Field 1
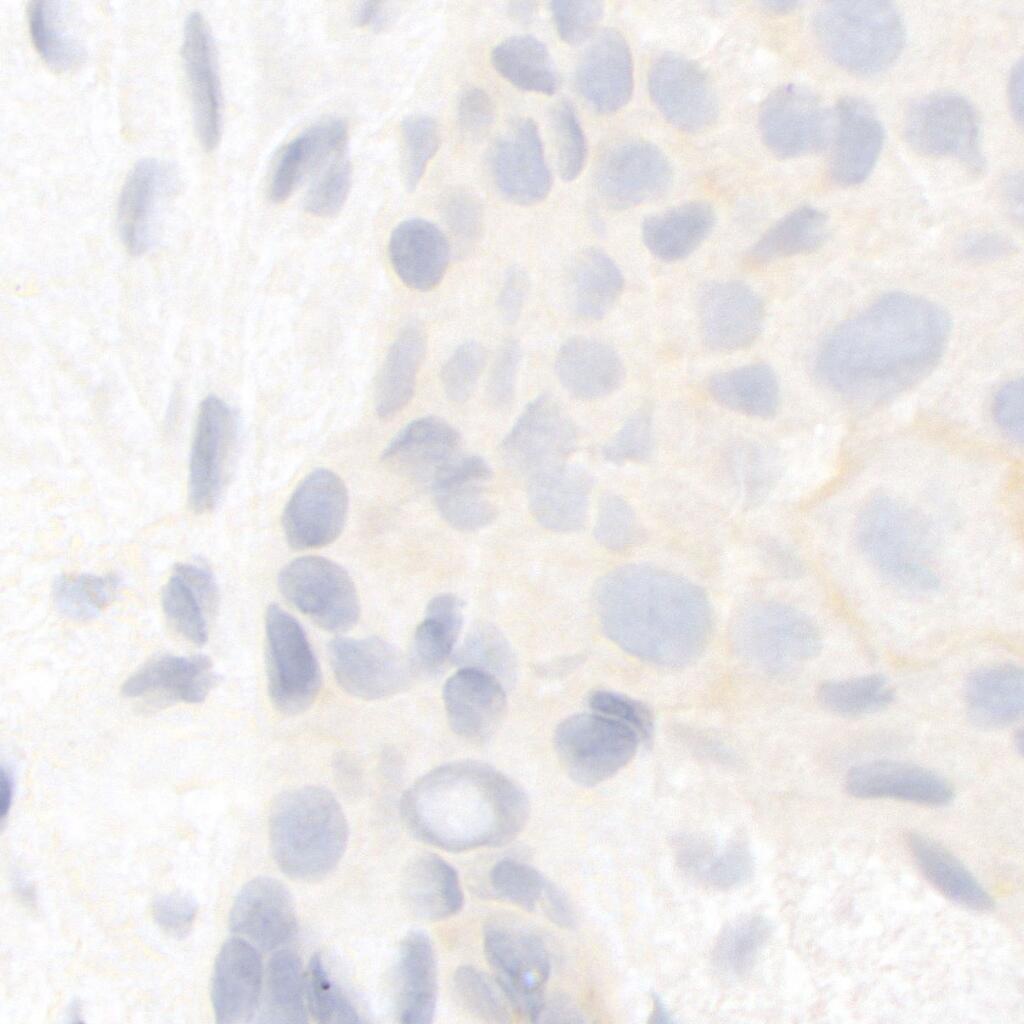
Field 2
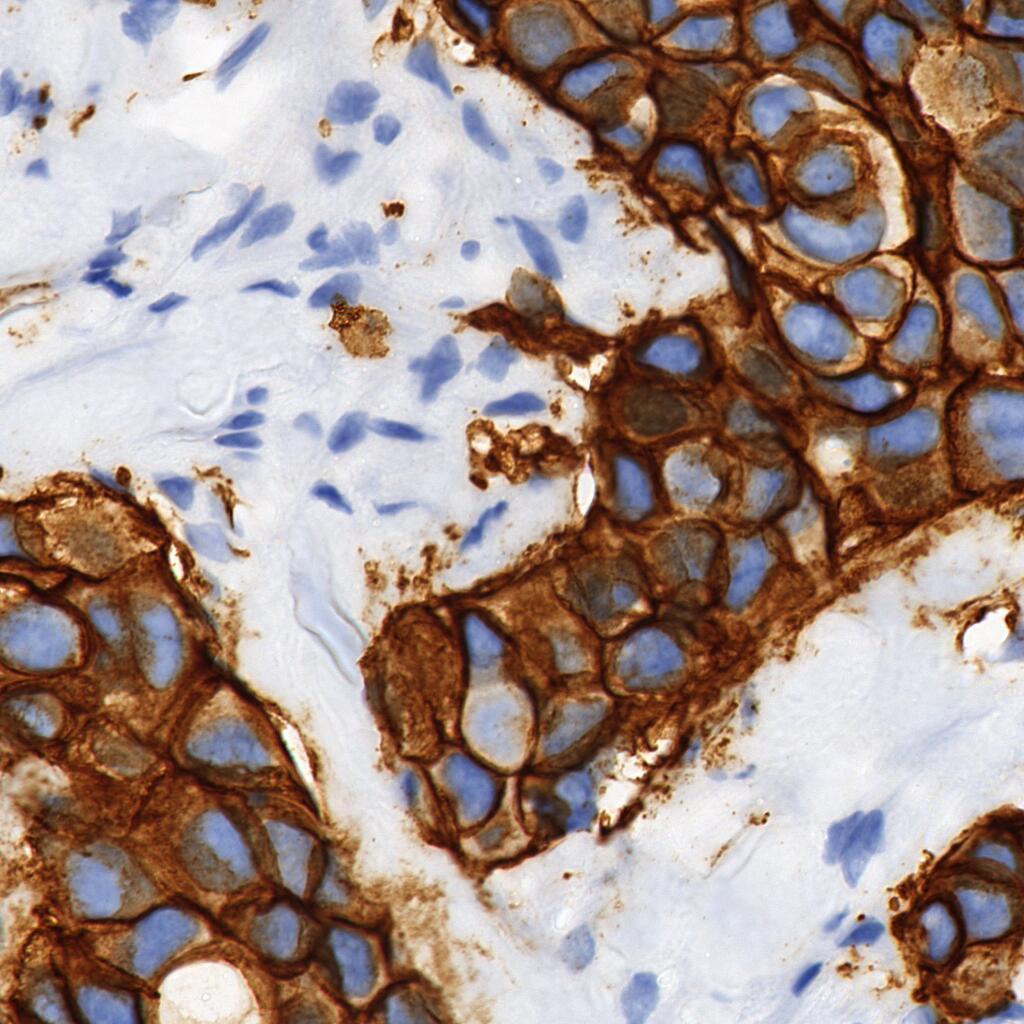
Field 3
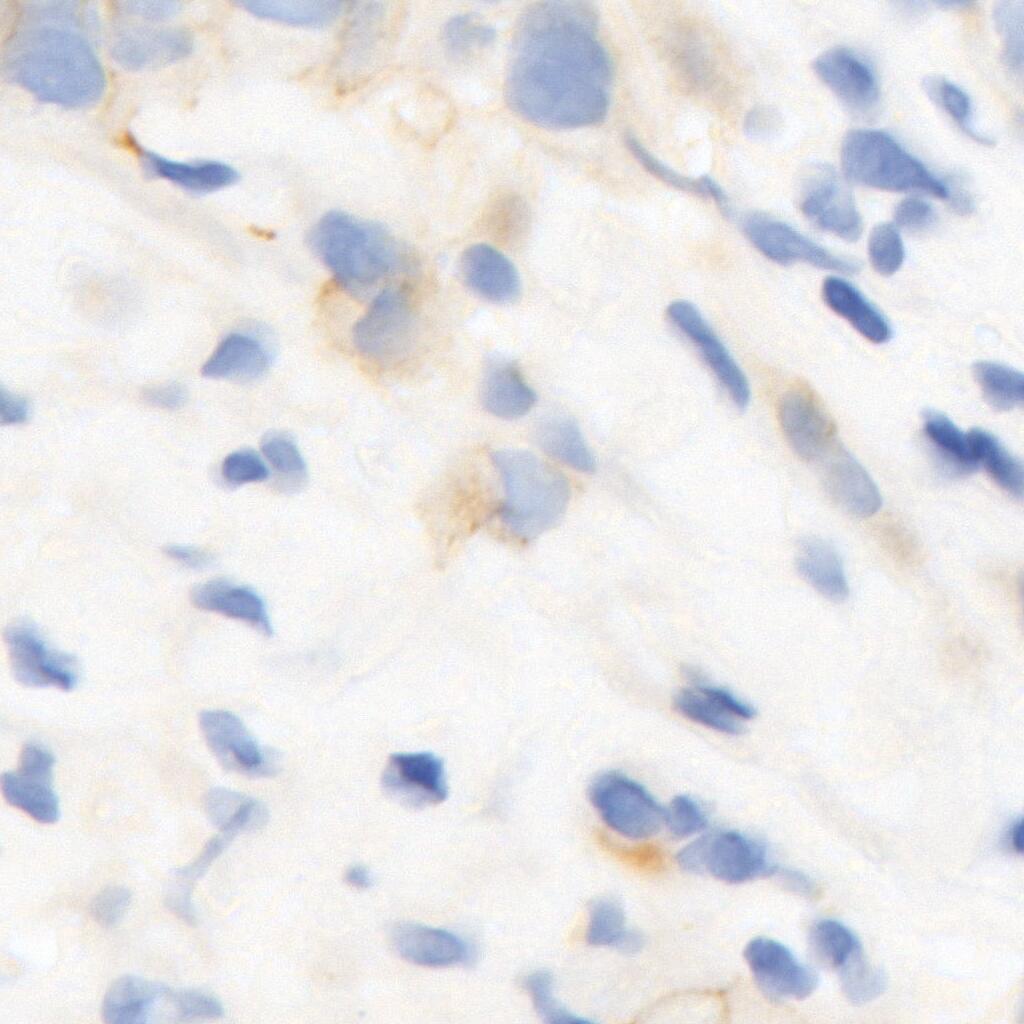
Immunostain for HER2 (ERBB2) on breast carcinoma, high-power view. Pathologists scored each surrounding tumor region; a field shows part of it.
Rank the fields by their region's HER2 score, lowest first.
Field 1 (0), Field 3 (1+), Field 2 (3+).
Field 1: negative.
Field 2: positive.
Field 3: negative.